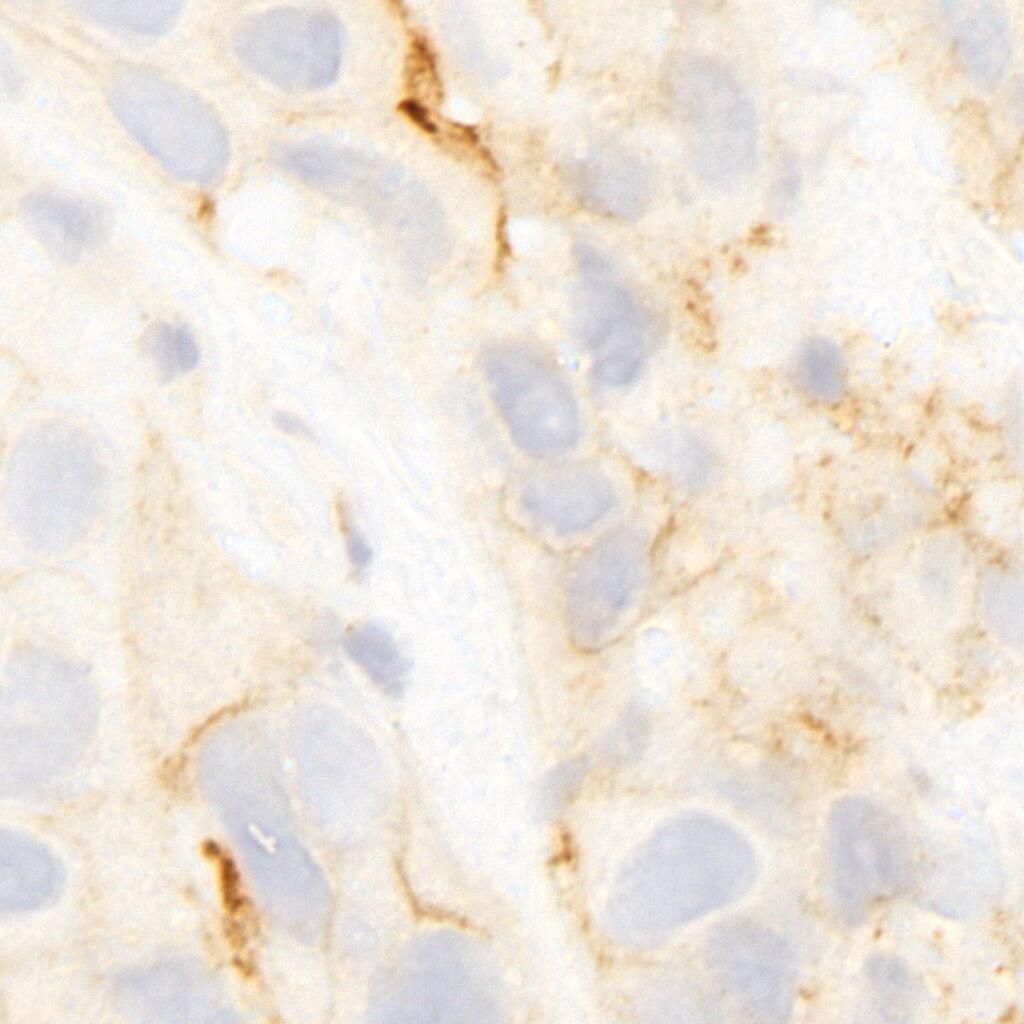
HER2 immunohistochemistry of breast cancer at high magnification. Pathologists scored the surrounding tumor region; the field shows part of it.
Region's HER2 IHC score: 1+
Interpretation: negative